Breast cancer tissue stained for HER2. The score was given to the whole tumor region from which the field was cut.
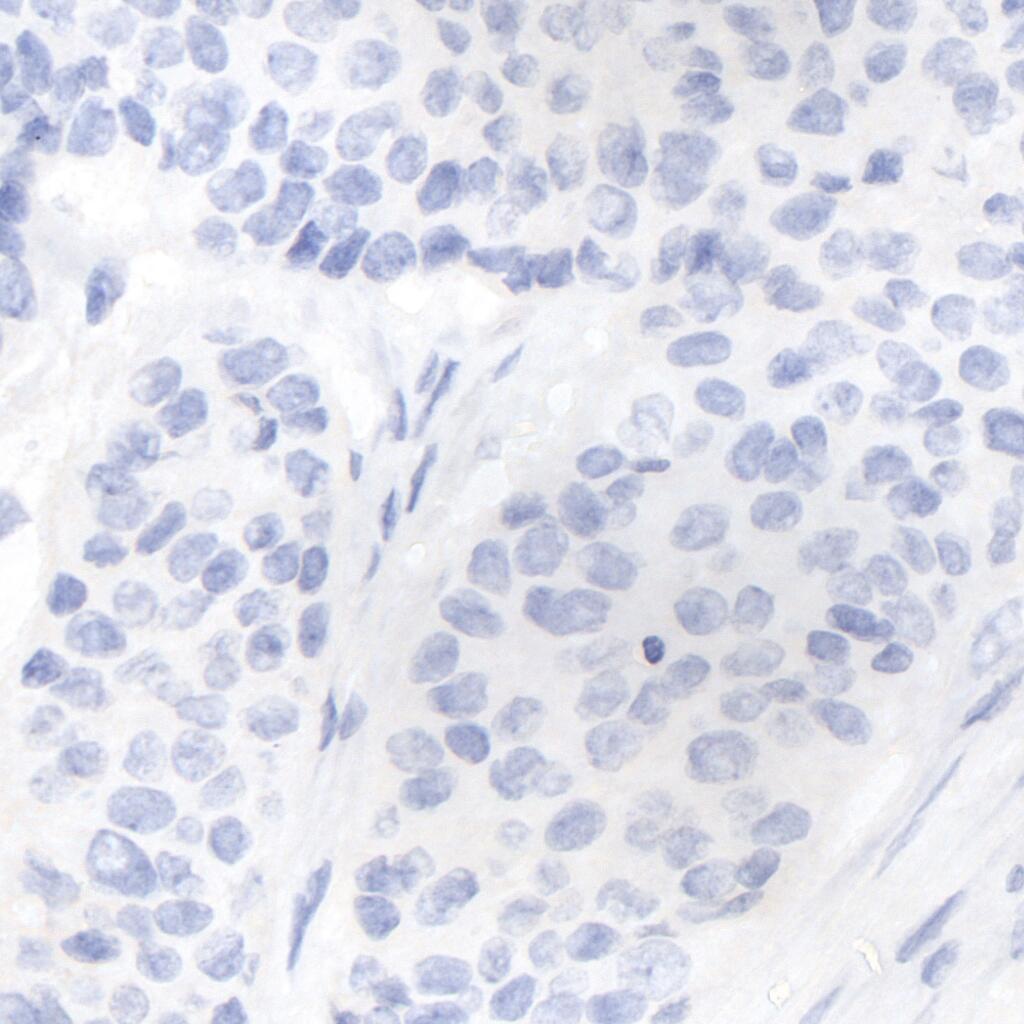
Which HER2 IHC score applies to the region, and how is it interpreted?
The region scores 0, which is negative.